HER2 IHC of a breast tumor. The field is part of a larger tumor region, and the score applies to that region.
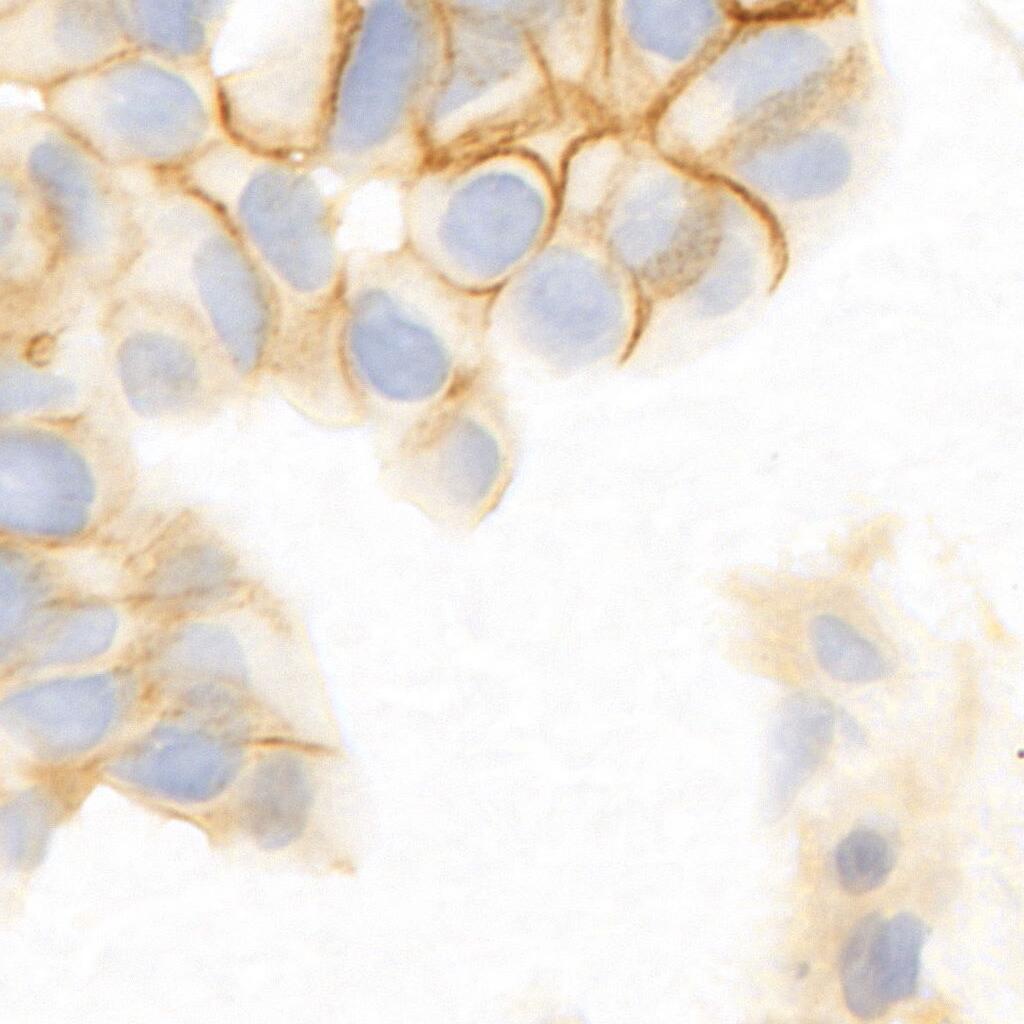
IHC score of the tumor region: 1+, negative. A patient's HER2 score is read over the whole tumor, not one field.